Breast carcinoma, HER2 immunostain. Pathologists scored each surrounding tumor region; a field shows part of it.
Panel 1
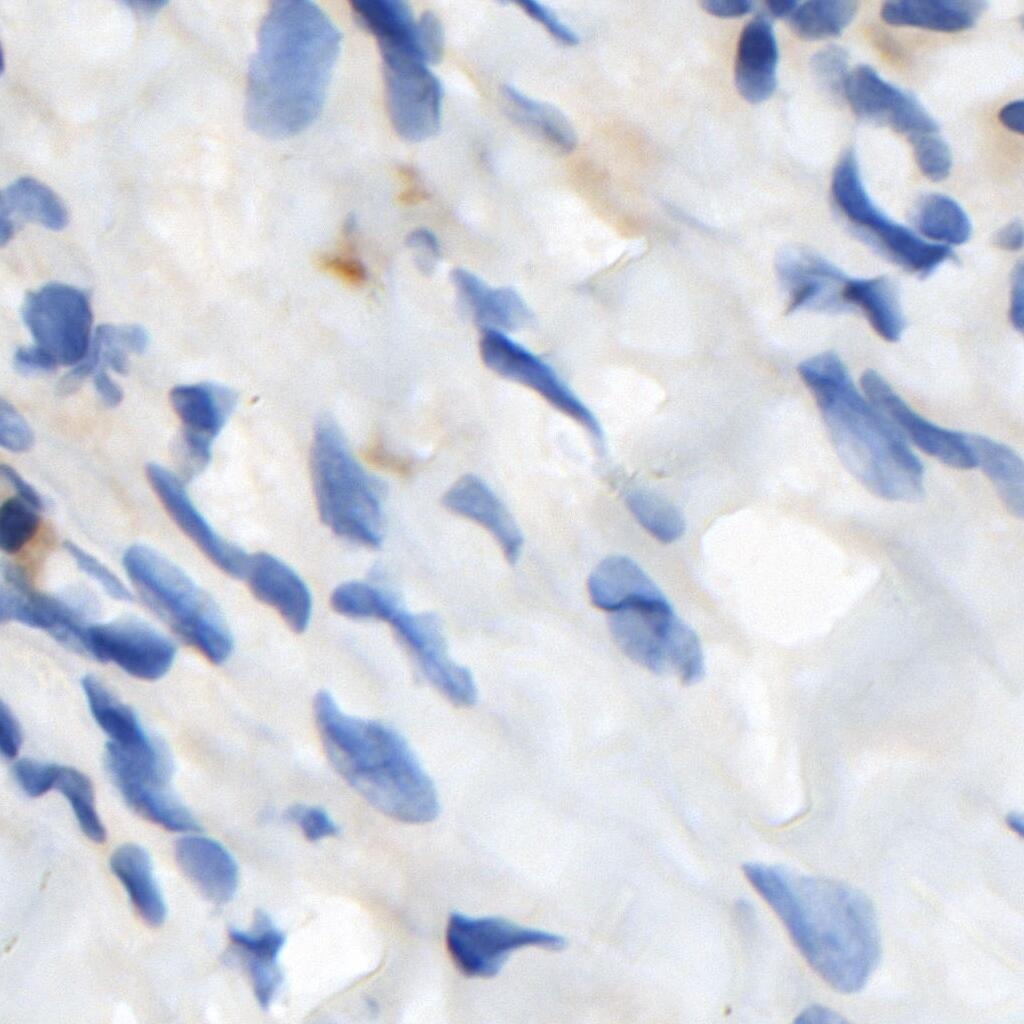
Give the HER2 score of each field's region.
The region scores 0, which is negative.
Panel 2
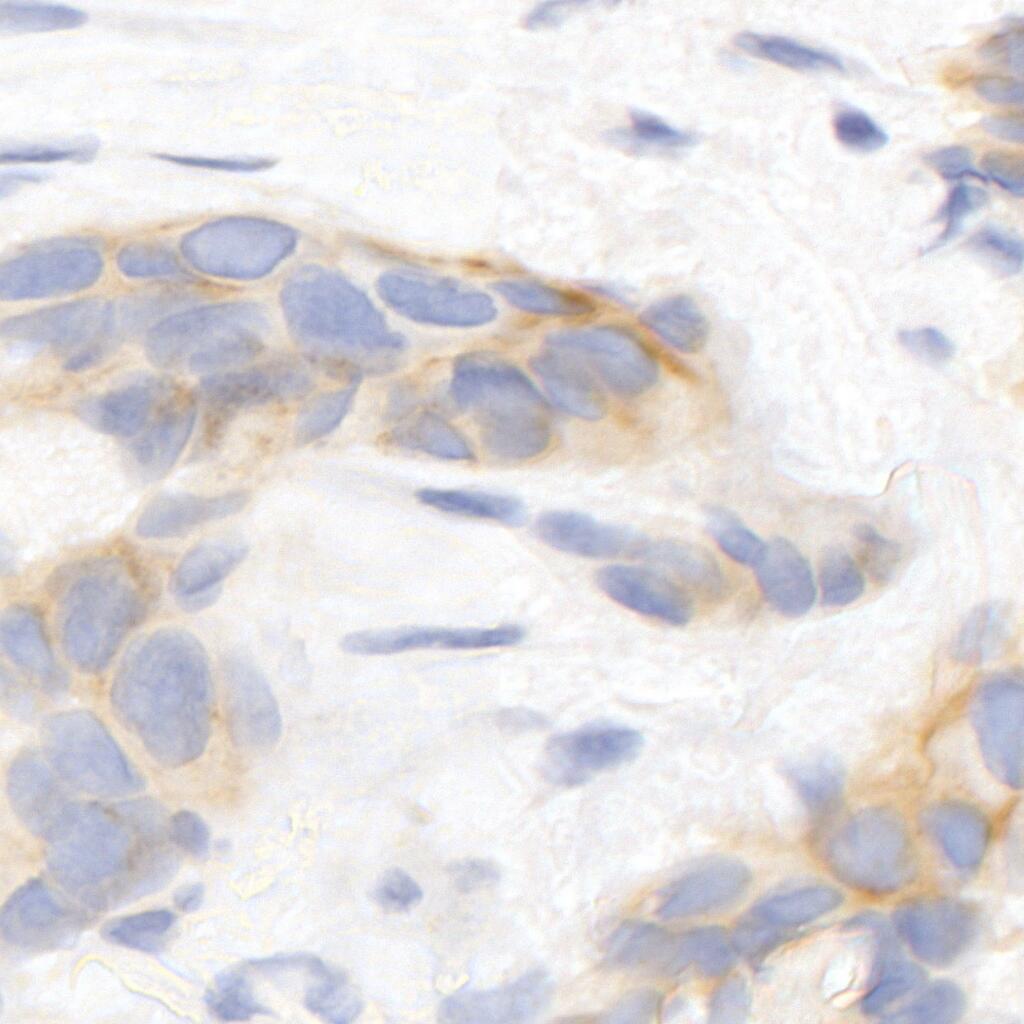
The region scores 1+, a score defined as faint or weak, incomplete membrane staining. The result is negative.